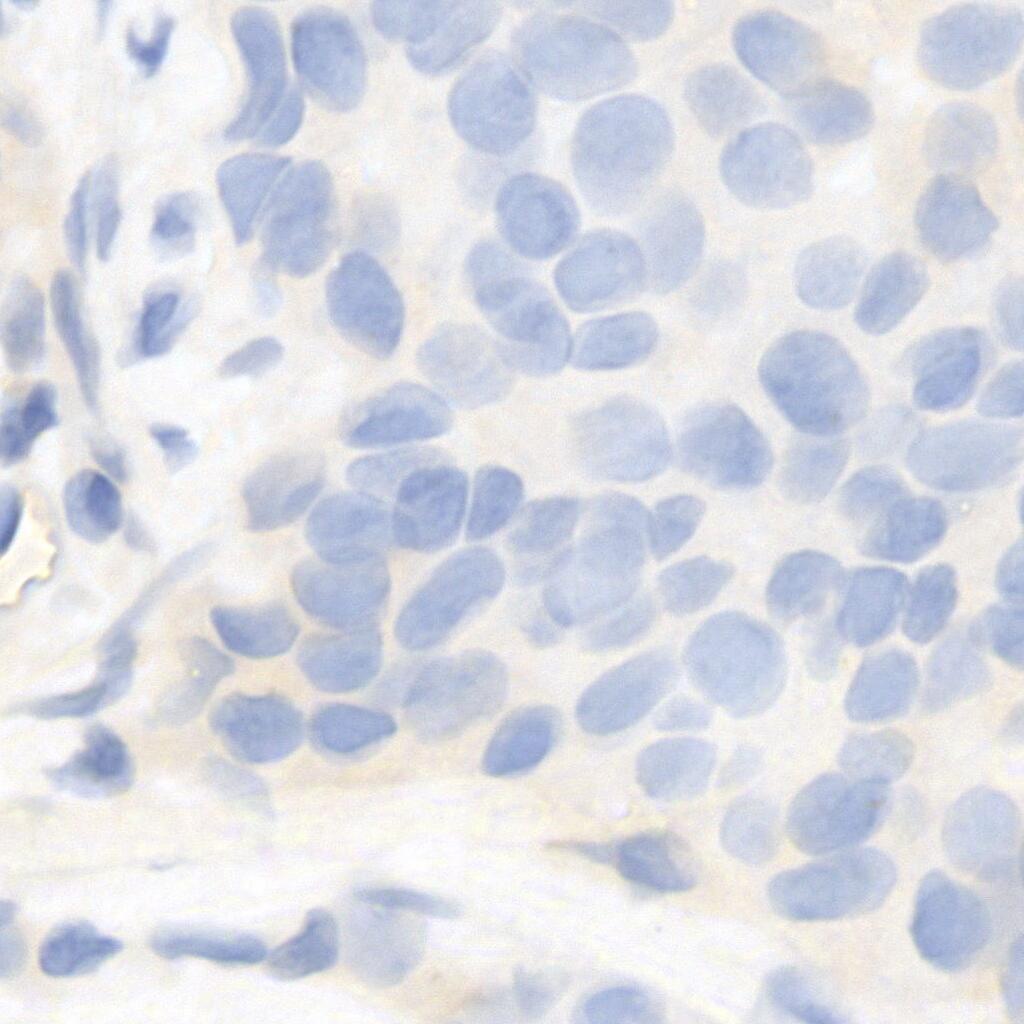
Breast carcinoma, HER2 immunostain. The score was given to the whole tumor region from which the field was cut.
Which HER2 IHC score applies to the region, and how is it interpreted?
HER2 score of the region: 0, negative.